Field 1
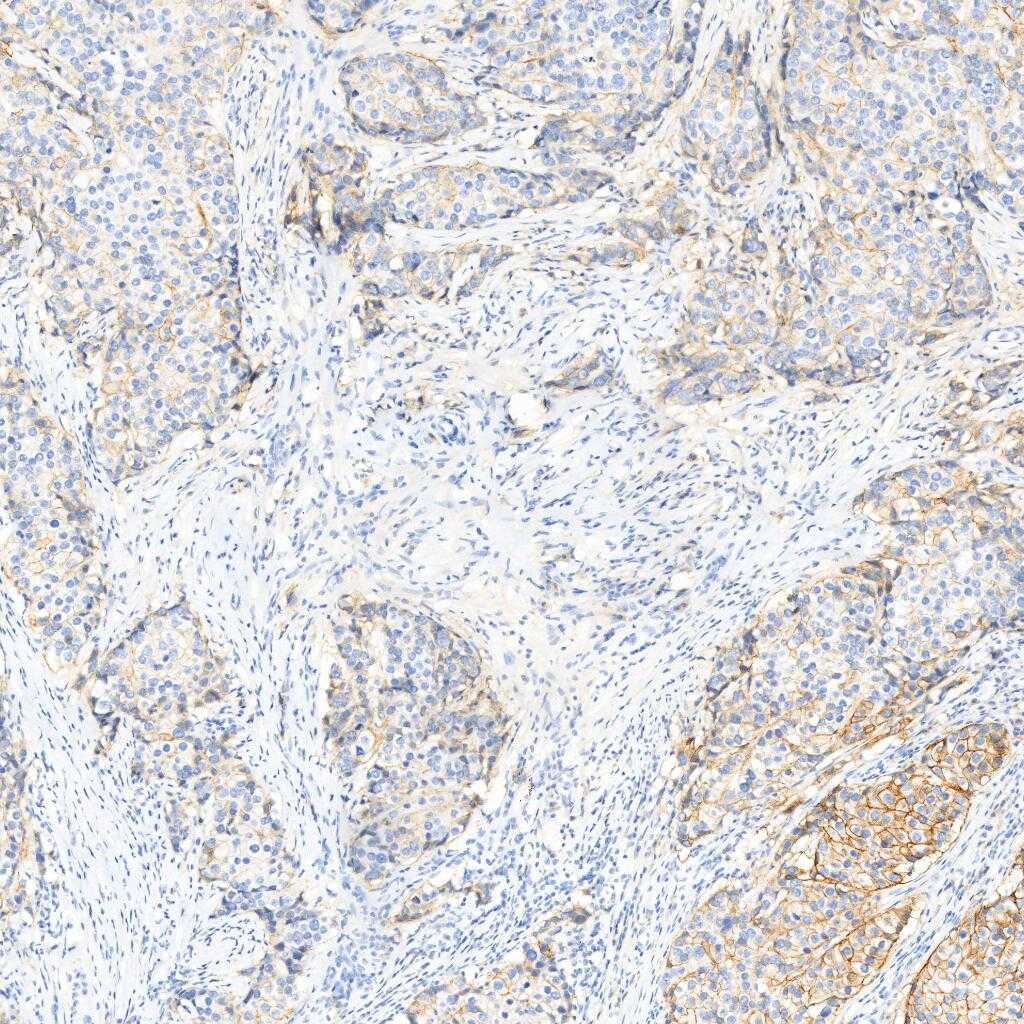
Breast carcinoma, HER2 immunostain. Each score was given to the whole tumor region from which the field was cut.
{"region_her2_score": "2+", "interpretation": "equivocal"}
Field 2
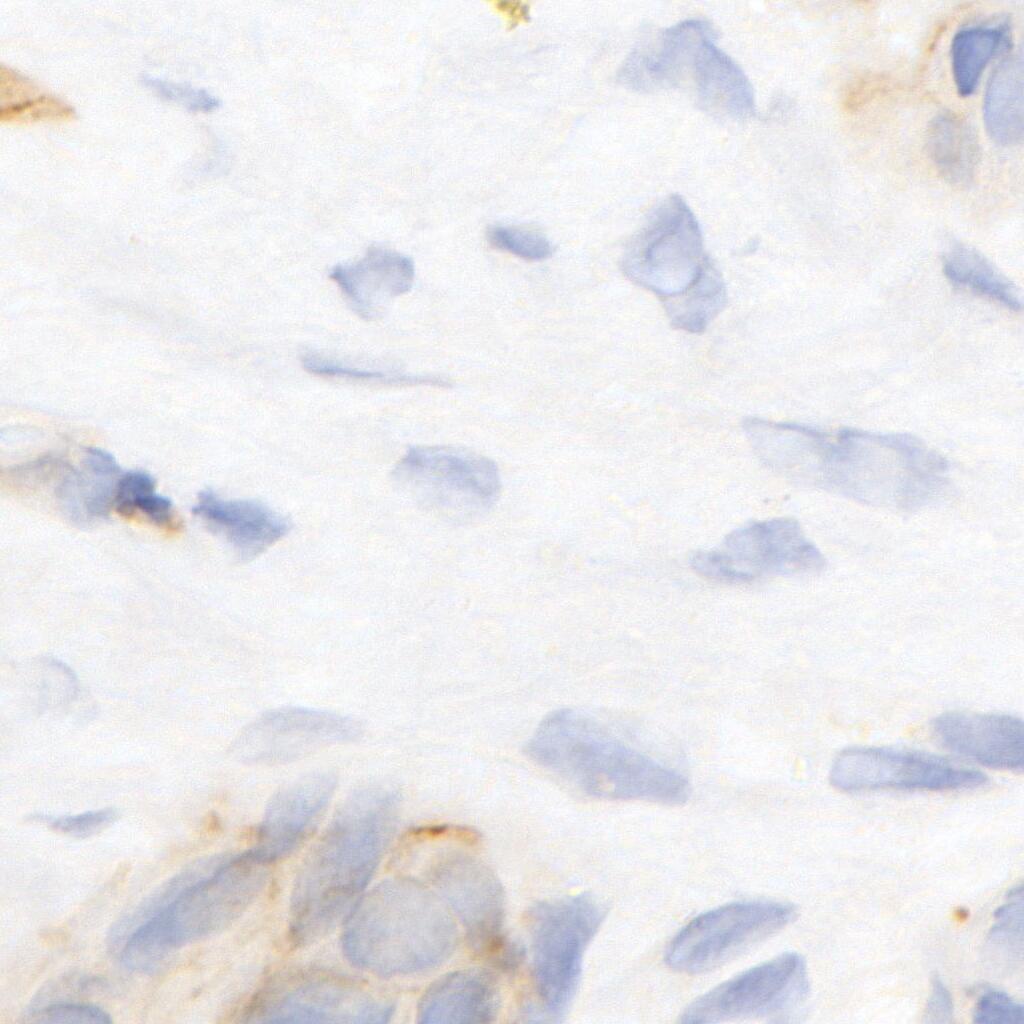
{"region_her2_ihc_score": "1+", "interpretation": "negative"}
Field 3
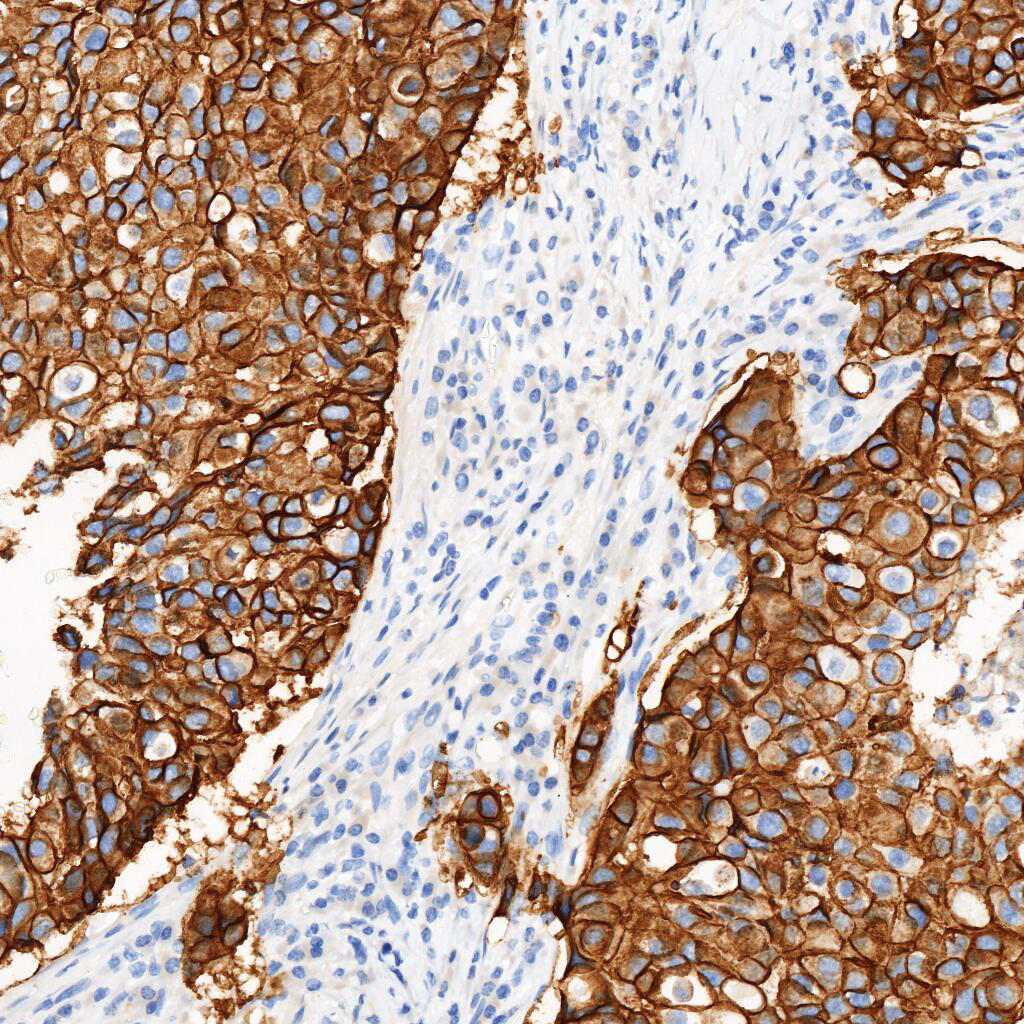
{"region_her2_ihc_score": "3+", "interpretation": "positive"}
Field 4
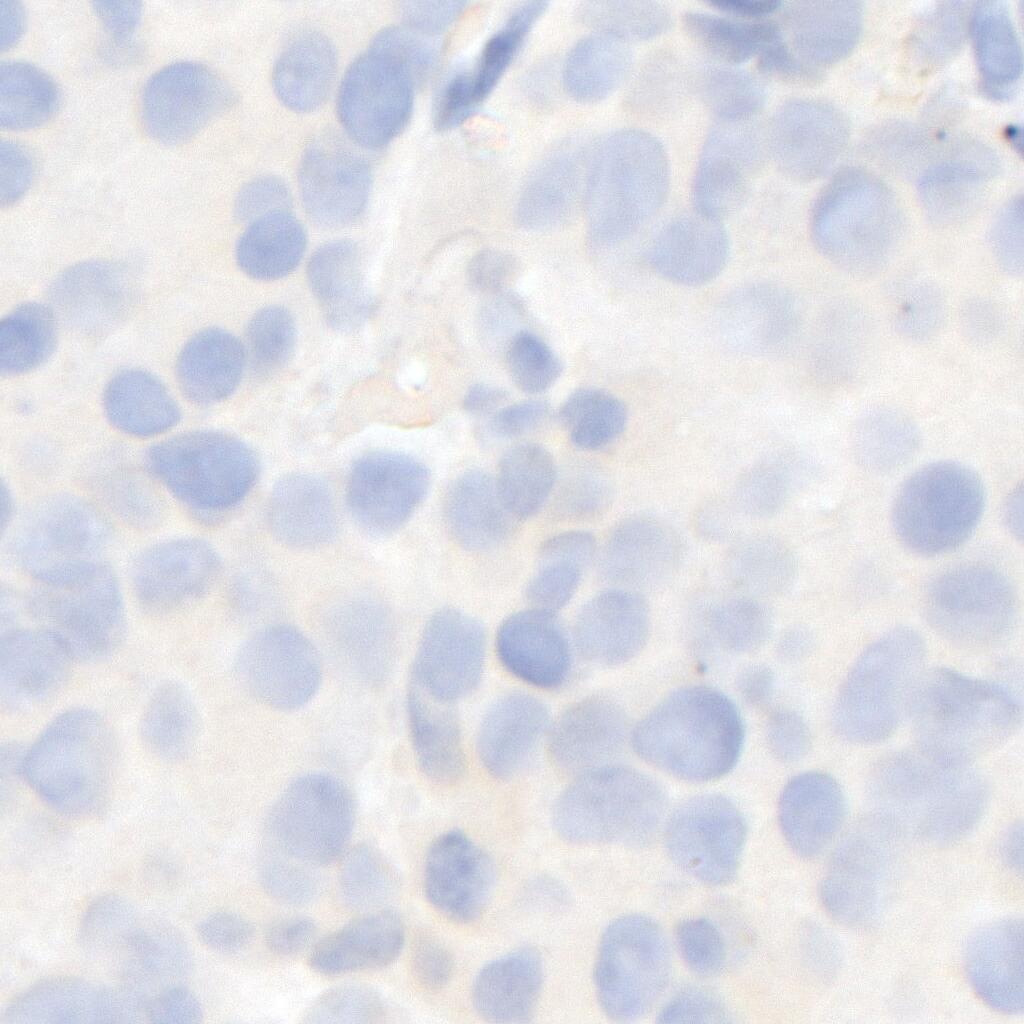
{"region_her2_ihc_score": "0", "interpretation": "negative"}